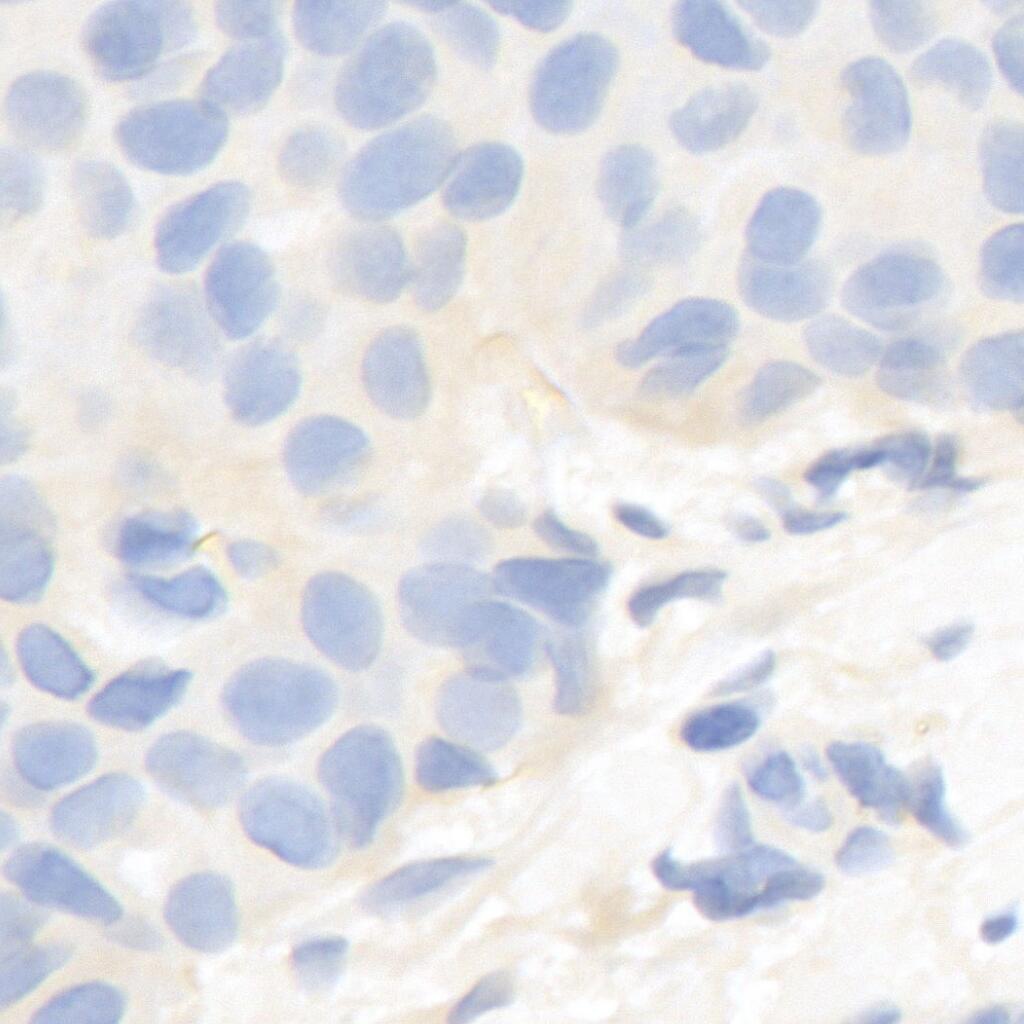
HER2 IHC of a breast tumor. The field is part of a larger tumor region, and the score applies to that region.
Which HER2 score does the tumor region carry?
Region's HER2 IHC score: 0 (negative).